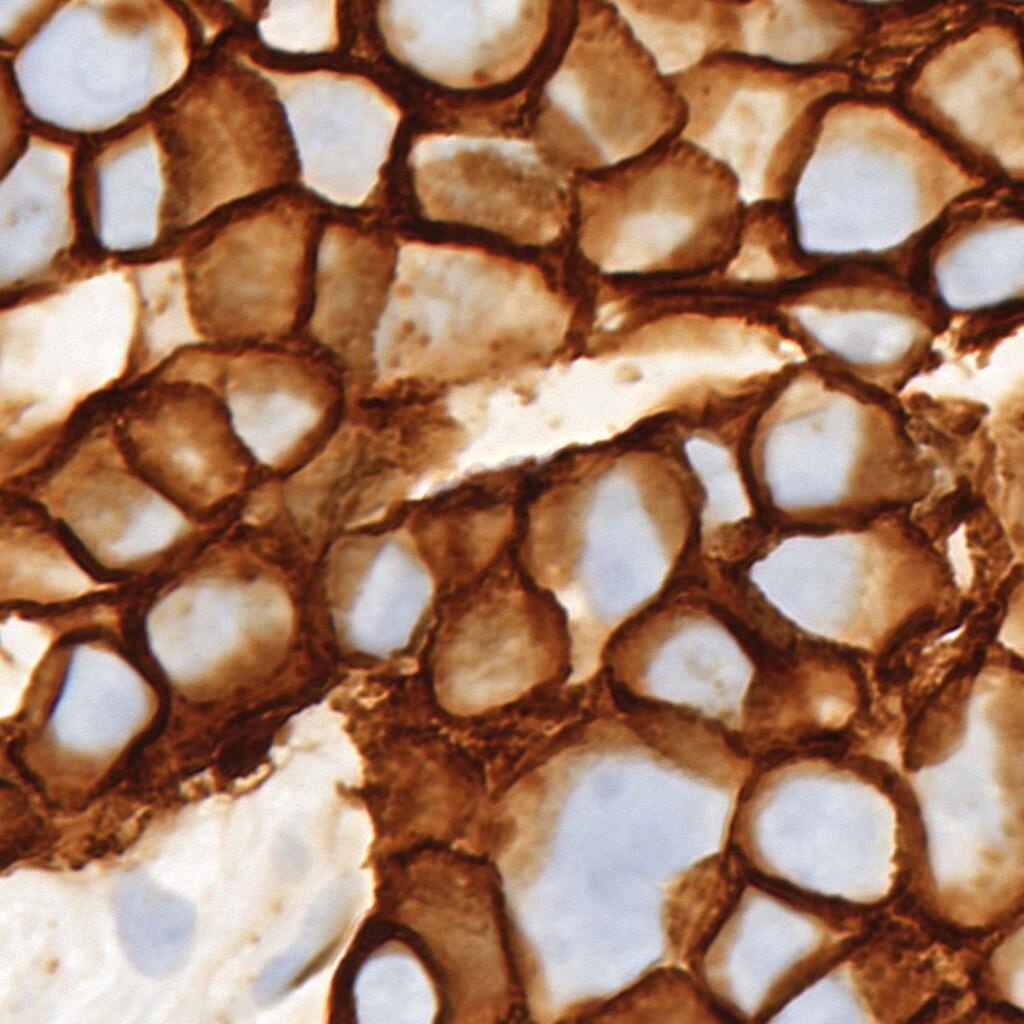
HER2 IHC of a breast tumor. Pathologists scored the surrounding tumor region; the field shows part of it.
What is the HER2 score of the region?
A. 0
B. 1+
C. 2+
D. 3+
D. 3+